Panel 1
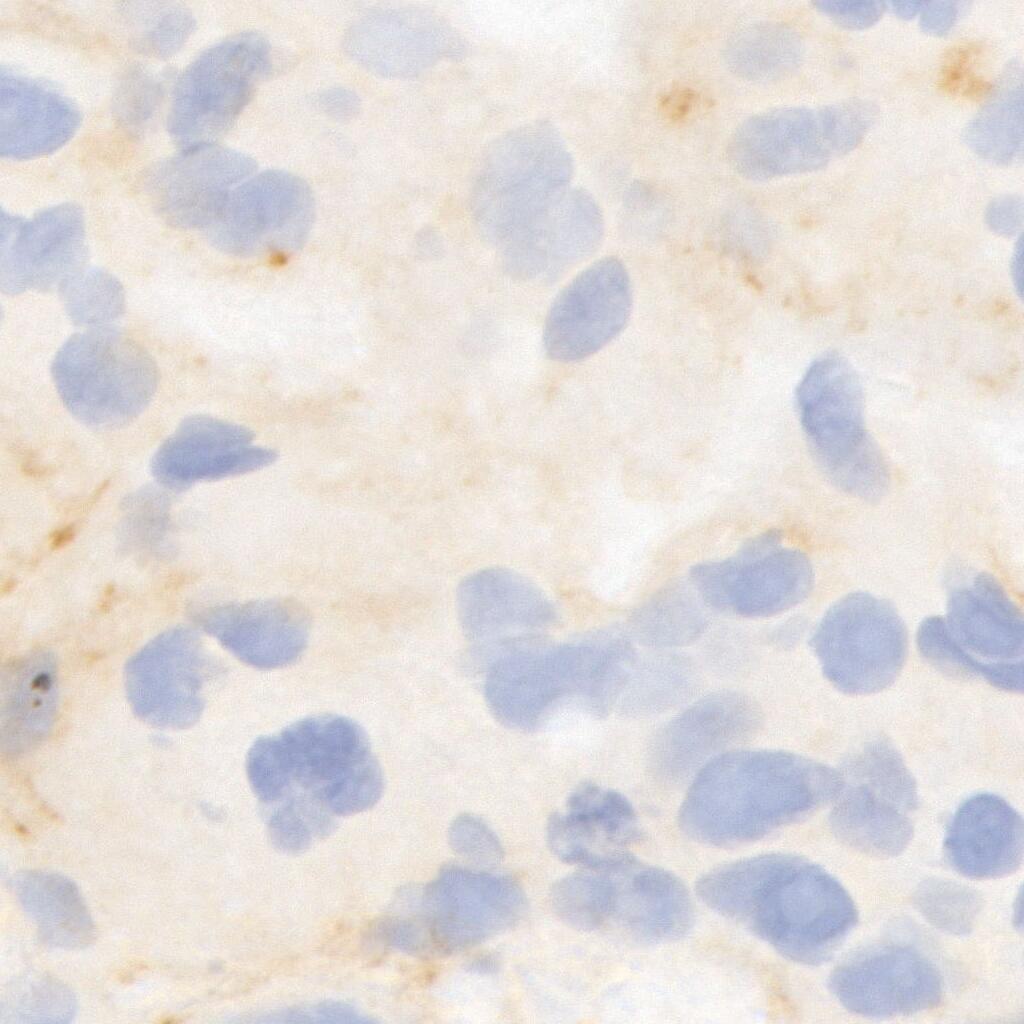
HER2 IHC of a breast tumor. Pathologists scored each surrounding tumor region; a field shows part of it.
HER2 score of the region: 1+
Interpretation: negative
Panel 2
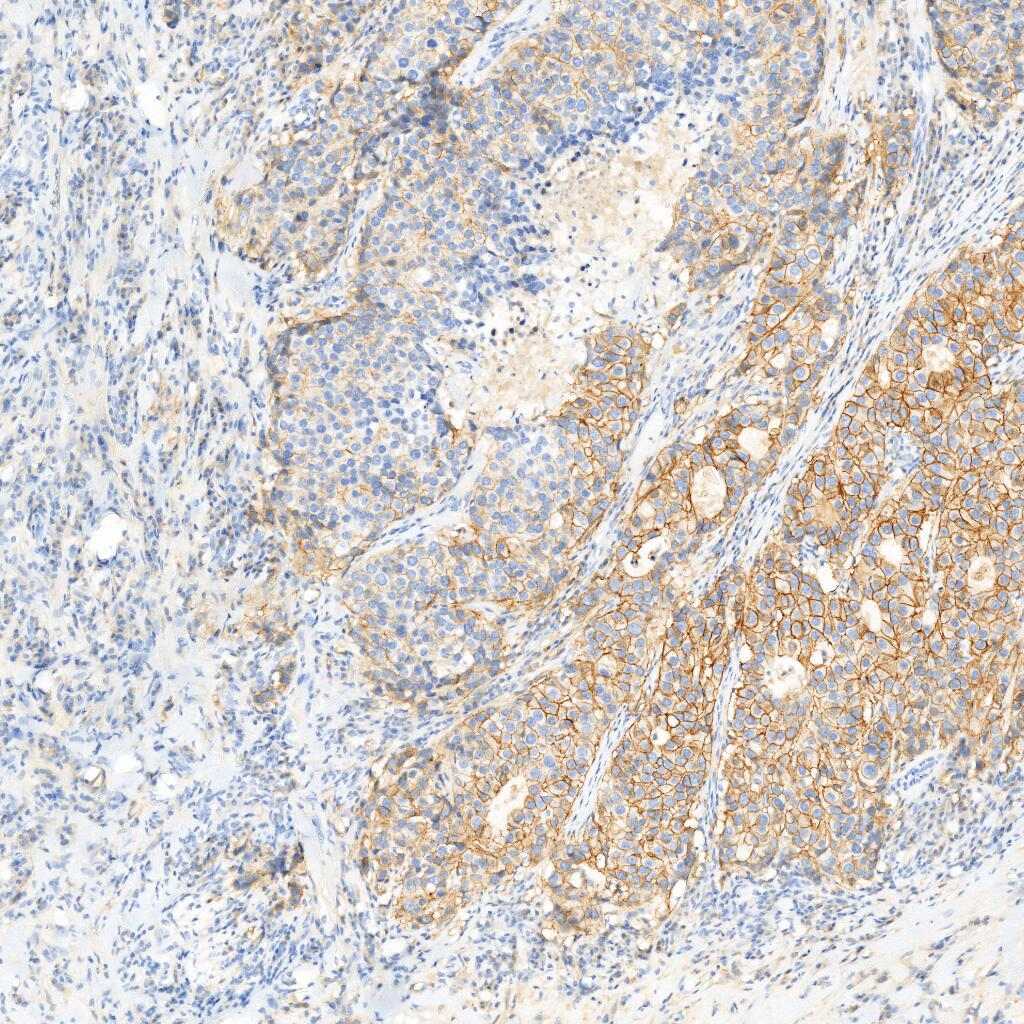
IHC score of the tumor region: 2+
Interpretation: equivocal
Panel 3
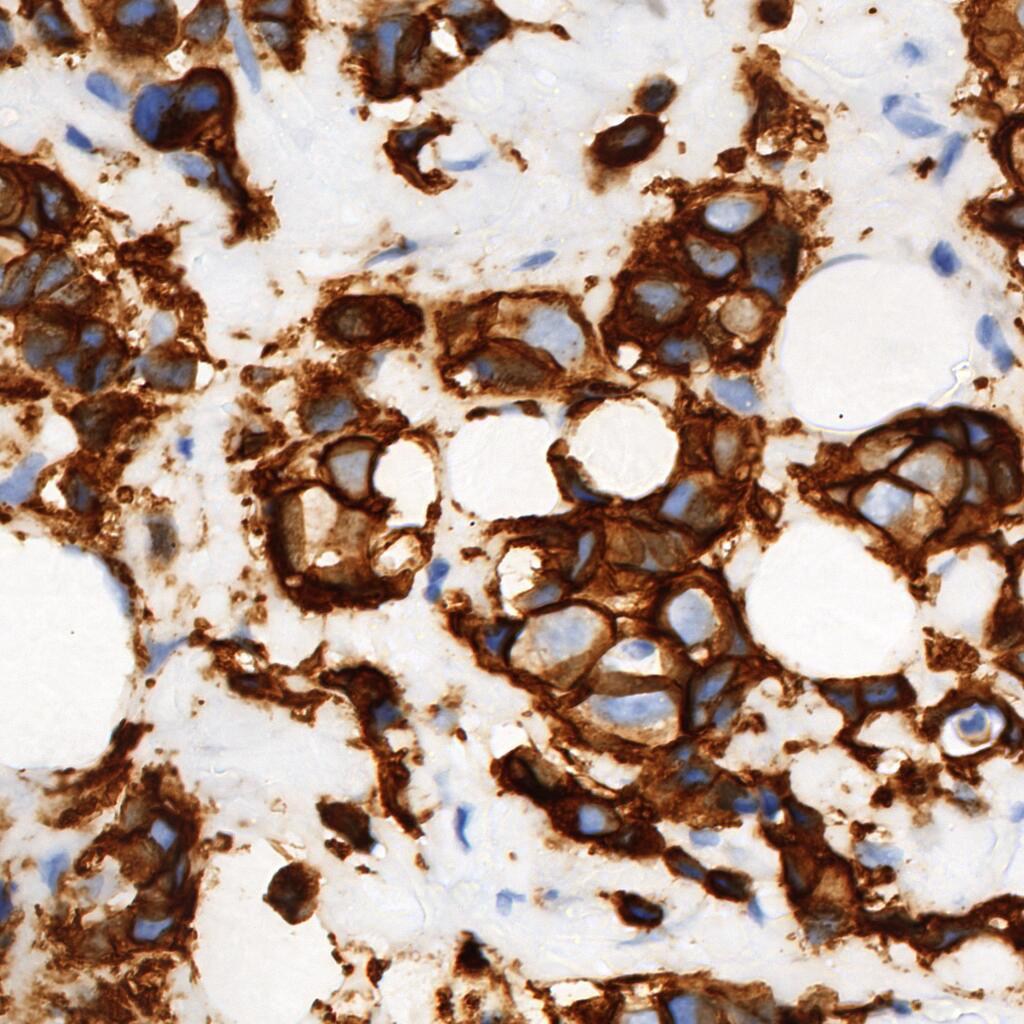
HER2 score of the region: 3+
Interpretation: positive